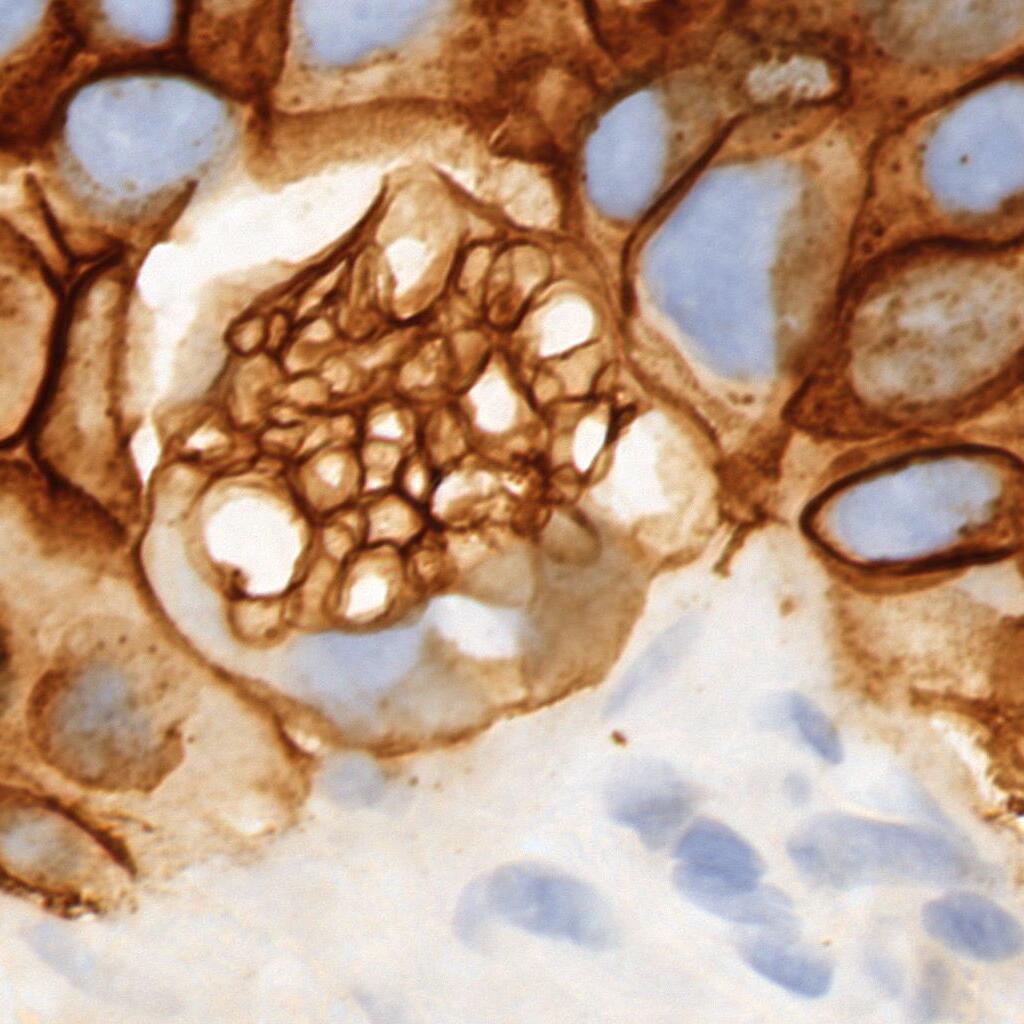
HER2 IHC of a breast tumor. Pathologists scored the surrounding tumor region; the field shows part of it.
IHC score of the tumor region: 3+ (positive).